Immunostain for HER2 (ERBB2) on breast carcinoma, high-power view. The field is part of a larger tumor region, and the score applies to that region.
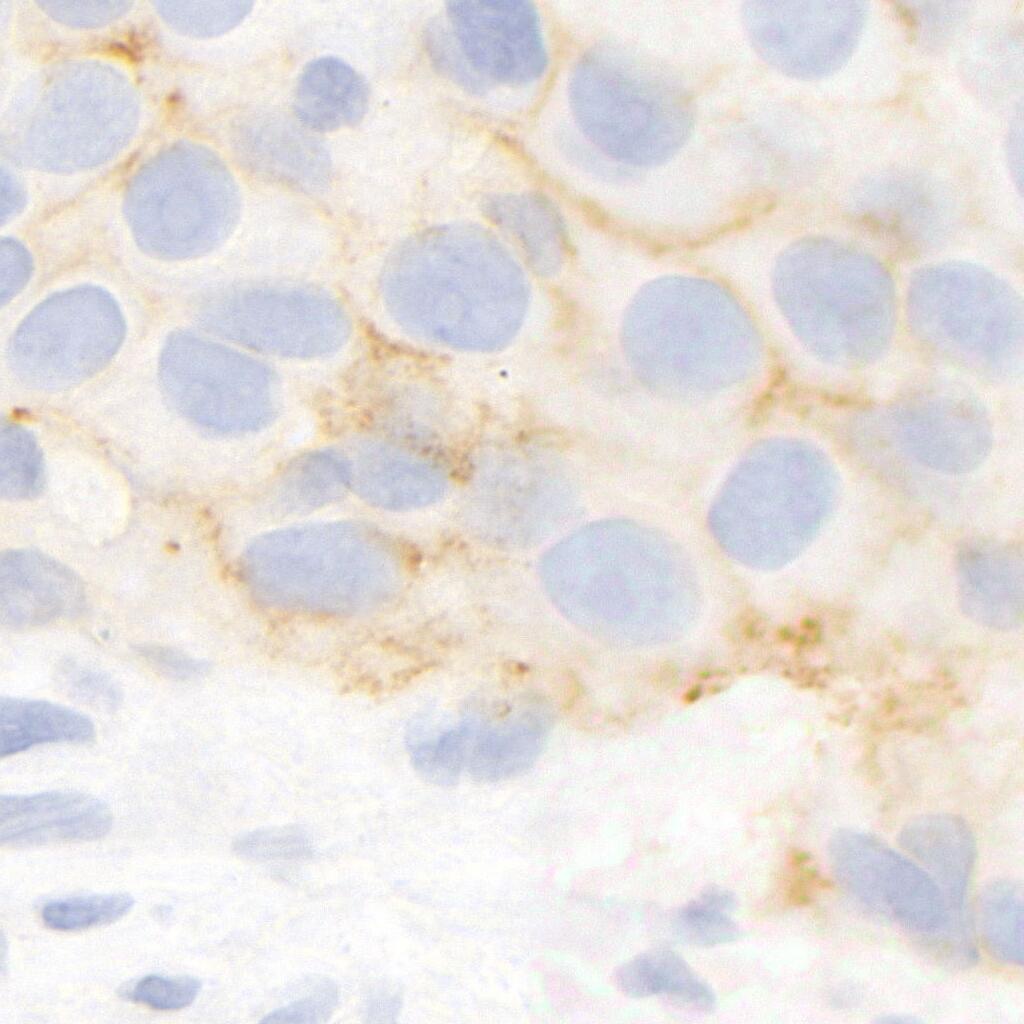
Region's HER2 IHC score: 1+
Interpretation: negative